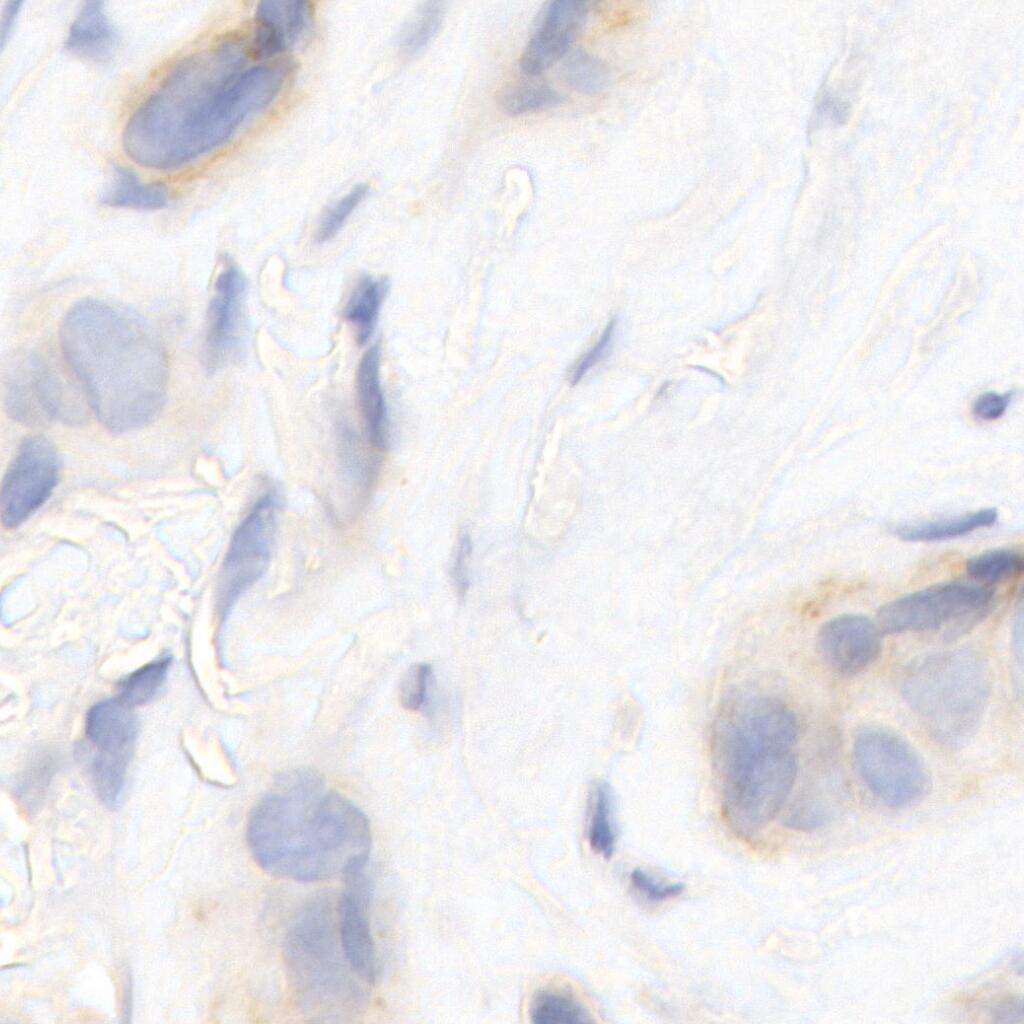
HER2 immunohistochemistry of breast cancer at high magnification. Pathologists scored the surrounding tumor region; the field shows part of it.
The region is negative for HER2 by immunohistochemistry (score 1+).